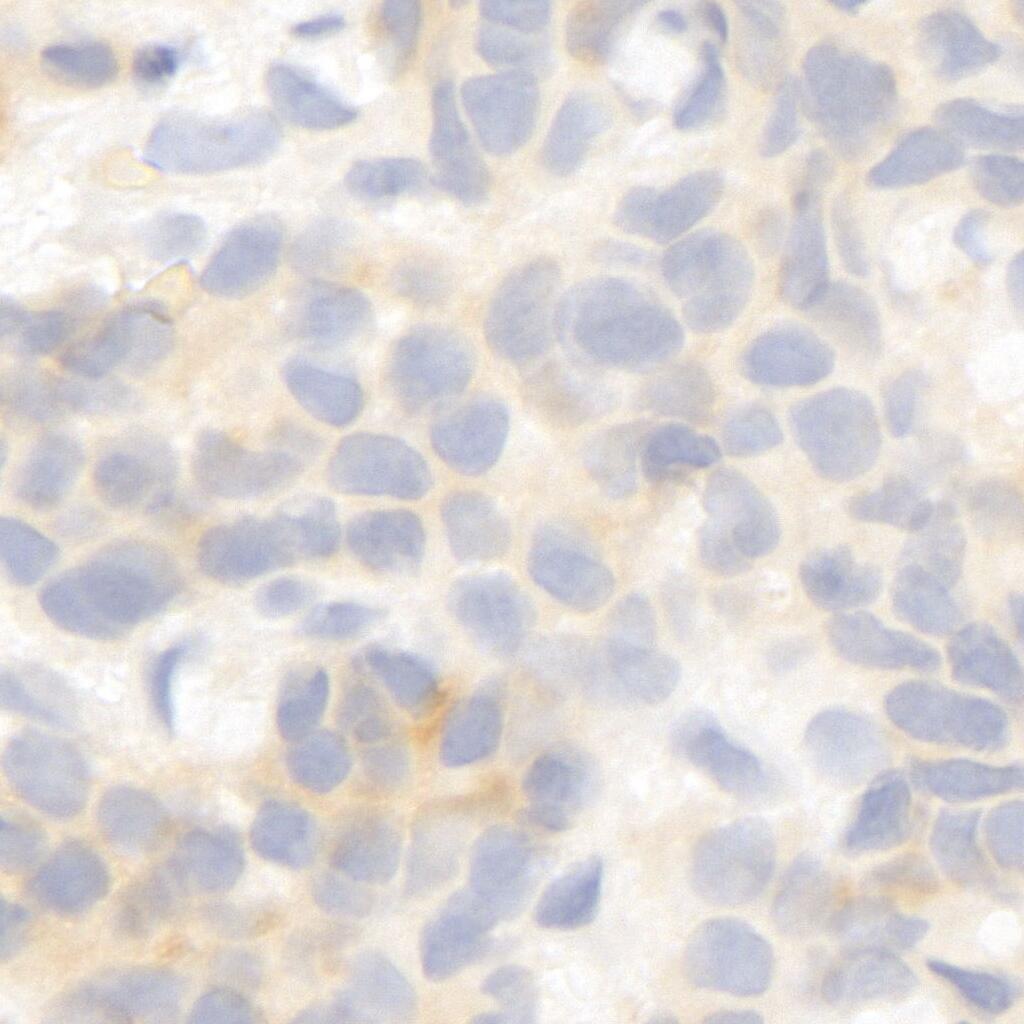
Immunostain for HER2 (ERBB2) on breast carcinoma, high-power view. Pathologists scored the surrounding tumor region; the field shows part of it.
Region's HER2 IHC score: 0
Interpretation: negative